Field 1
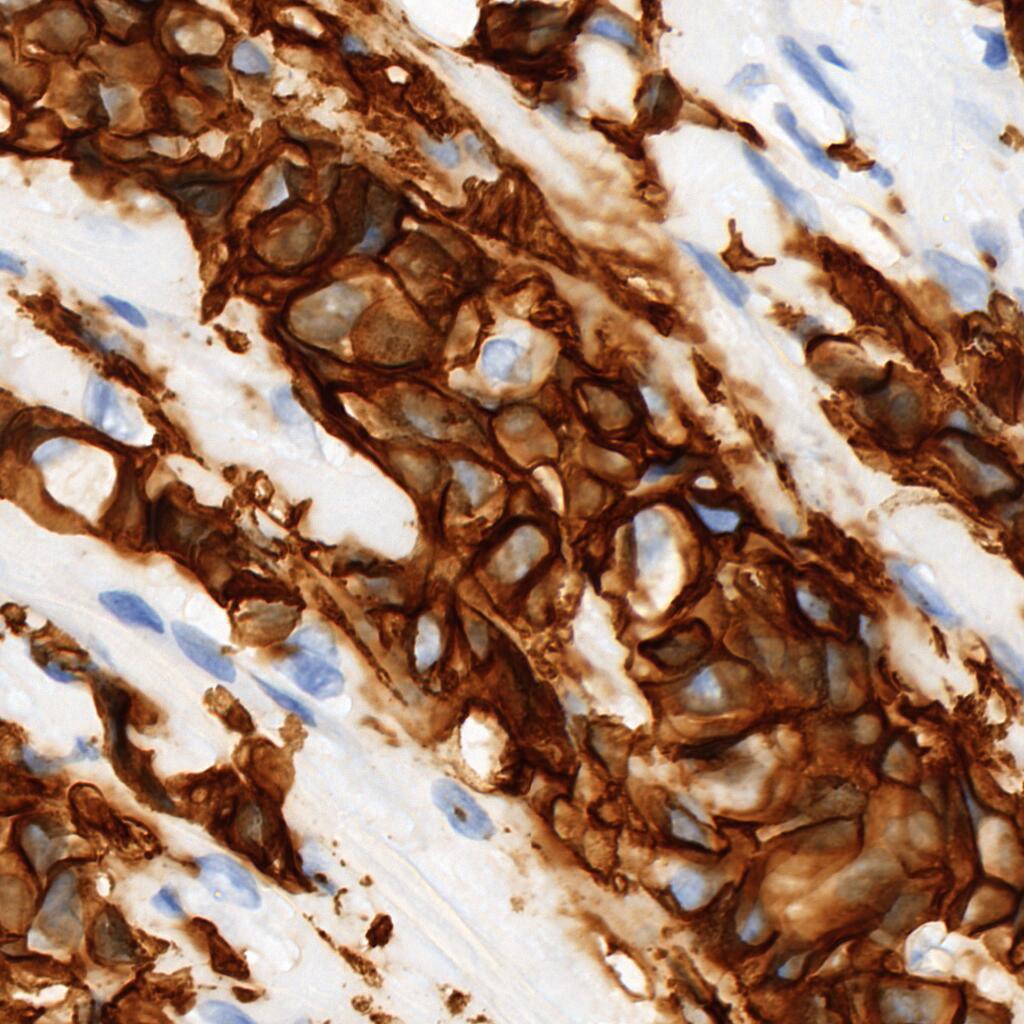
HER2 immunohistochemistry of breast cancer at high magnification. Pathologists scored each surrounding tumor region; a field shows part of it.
{"region_her2_score": "3+", "interpretation": "positive"}
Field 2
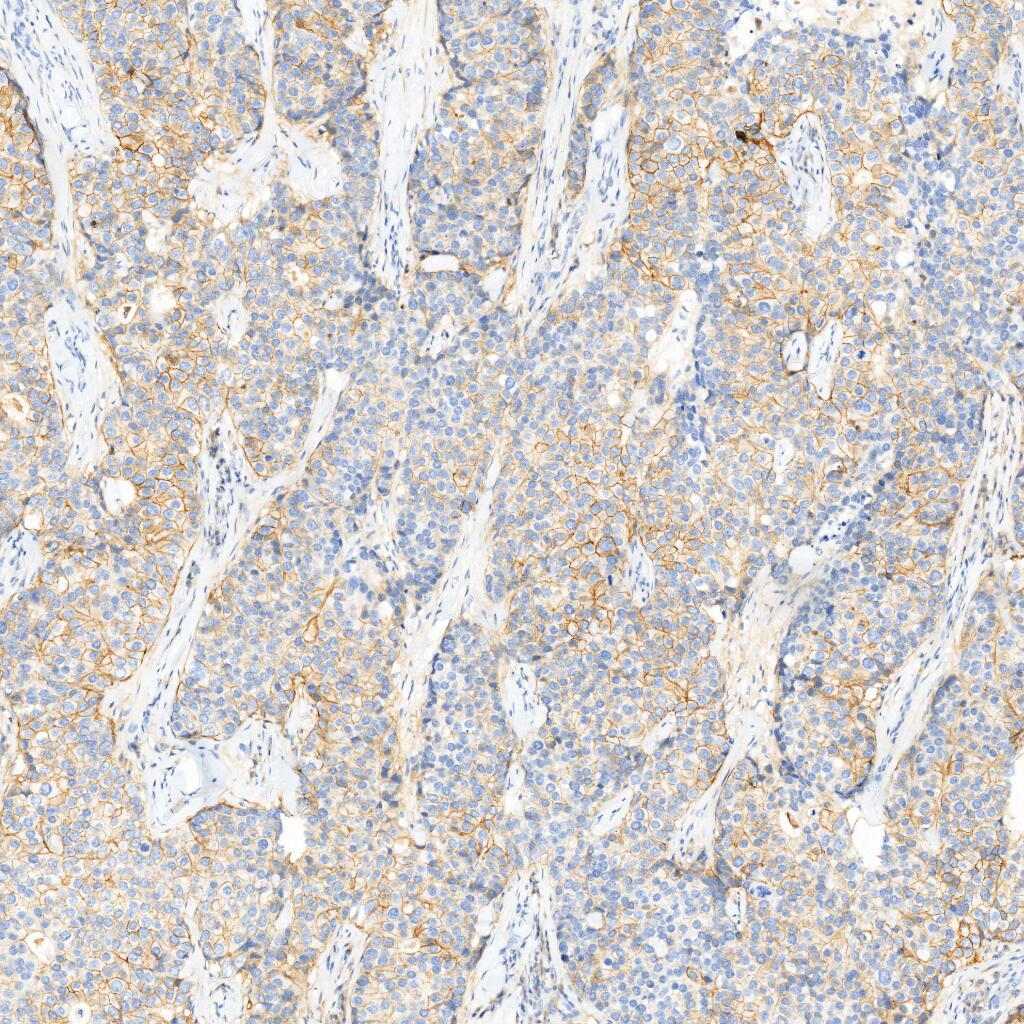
{"region_her2_score": "2+", "interpretation": "equivocal"}
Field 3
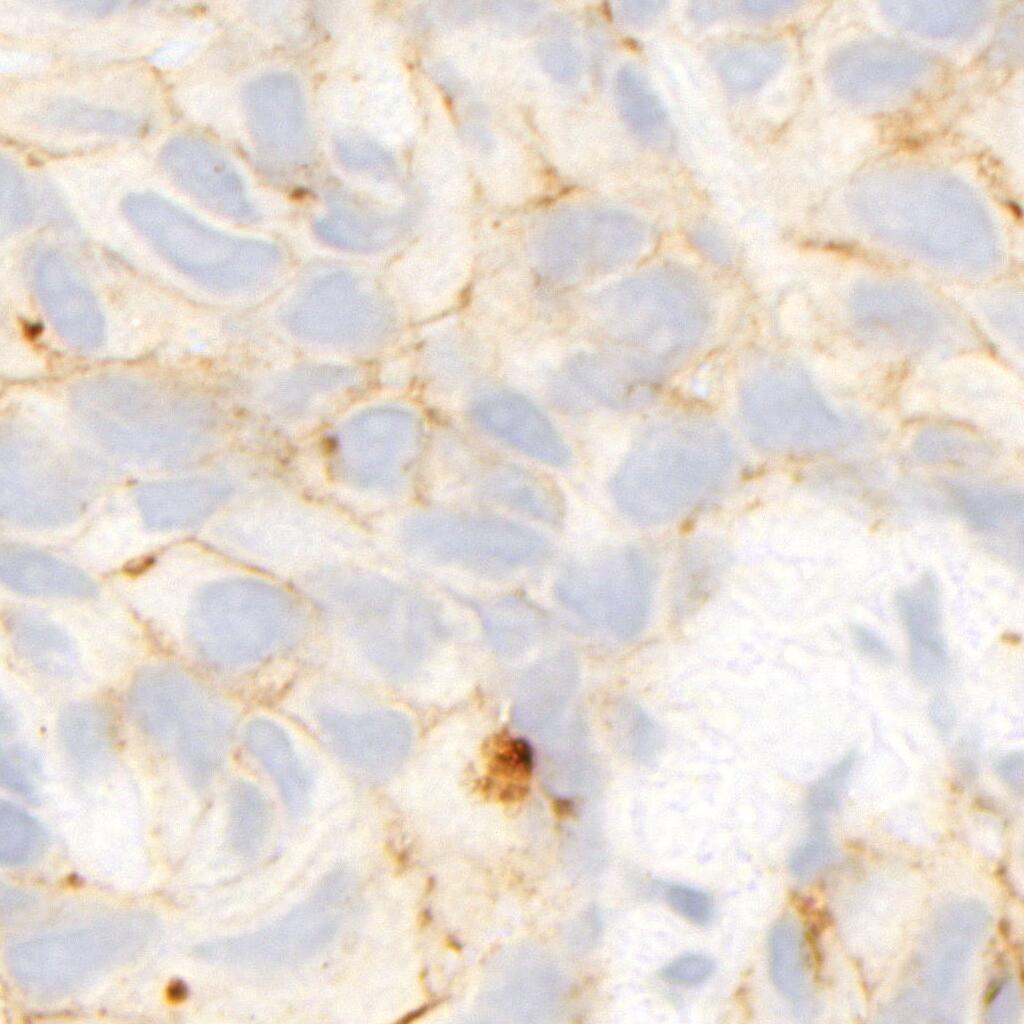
{"region_her2_ihc_score": "1+", "interpretation": "negative"}